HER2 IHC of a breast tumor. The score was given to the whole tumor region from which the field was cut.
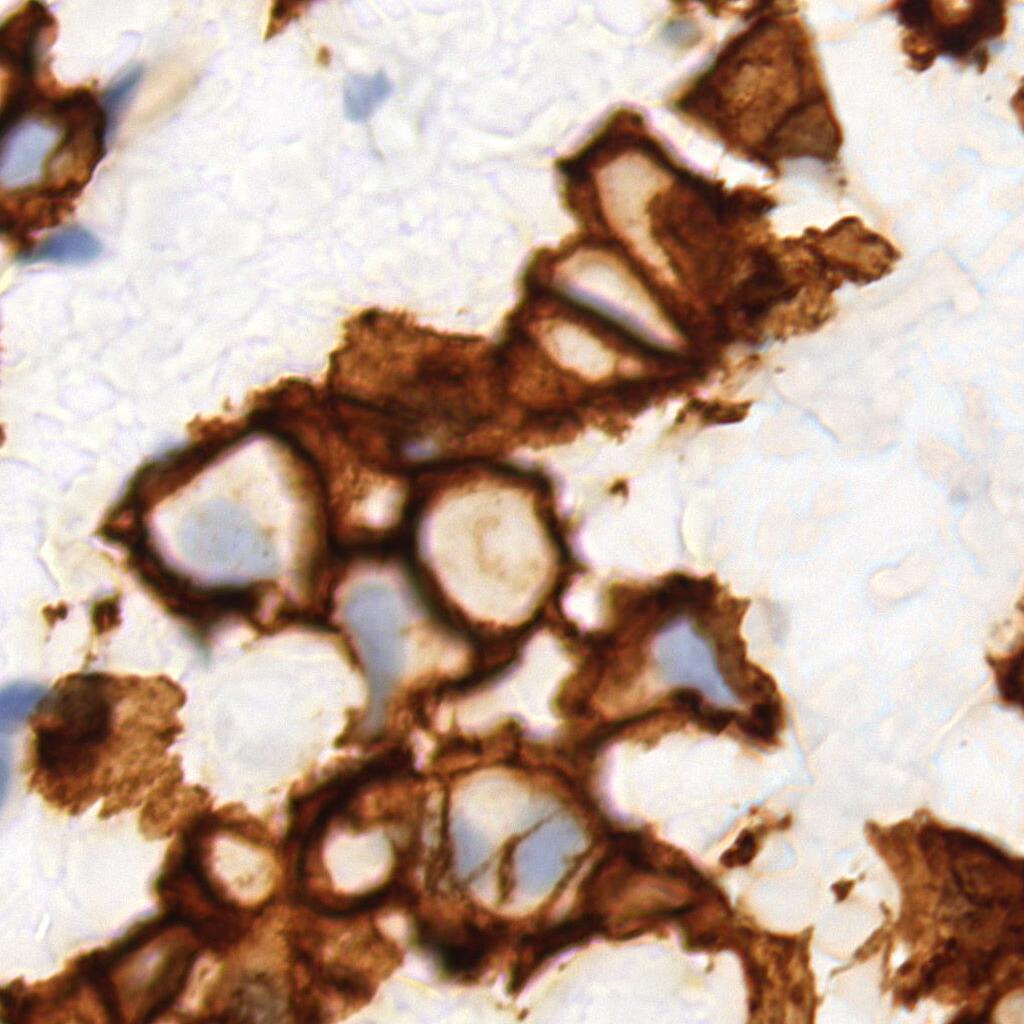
IHC score of the tumor region: 3+
Interpretation: positive